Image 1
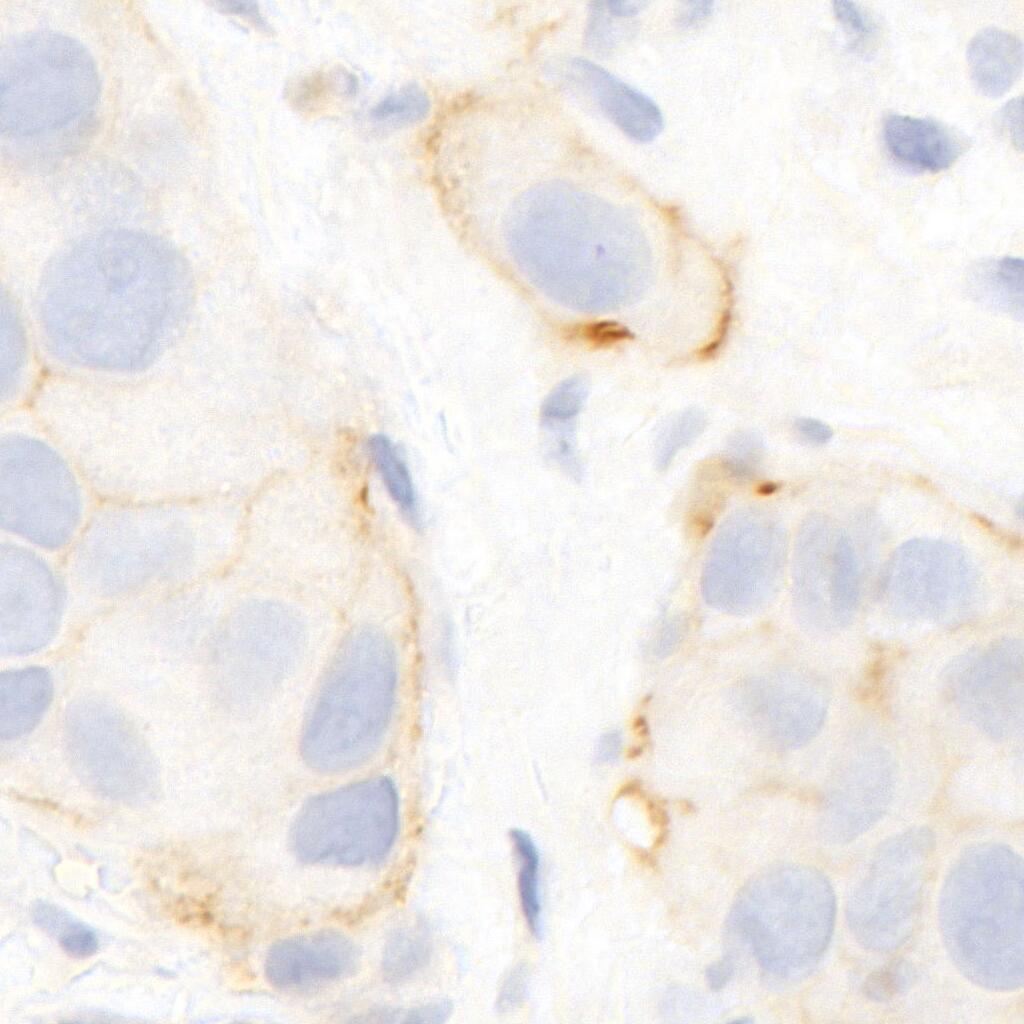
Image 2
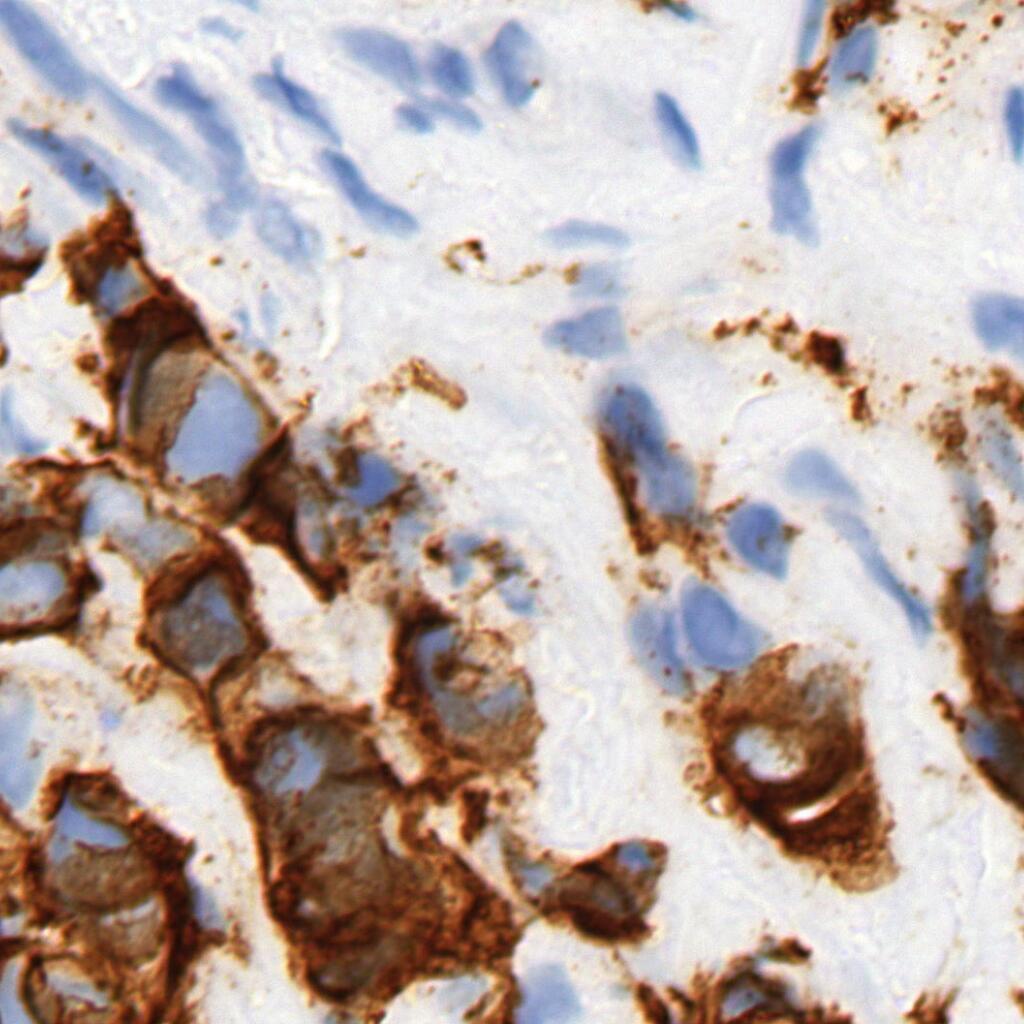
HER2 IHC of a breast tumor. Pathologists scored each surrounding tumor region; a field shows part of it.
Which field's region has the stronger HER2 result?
The region of Image 2 (3+) scores higher than the region of Image 1 (1+).
Image 1: negative.
Image 2: positive.